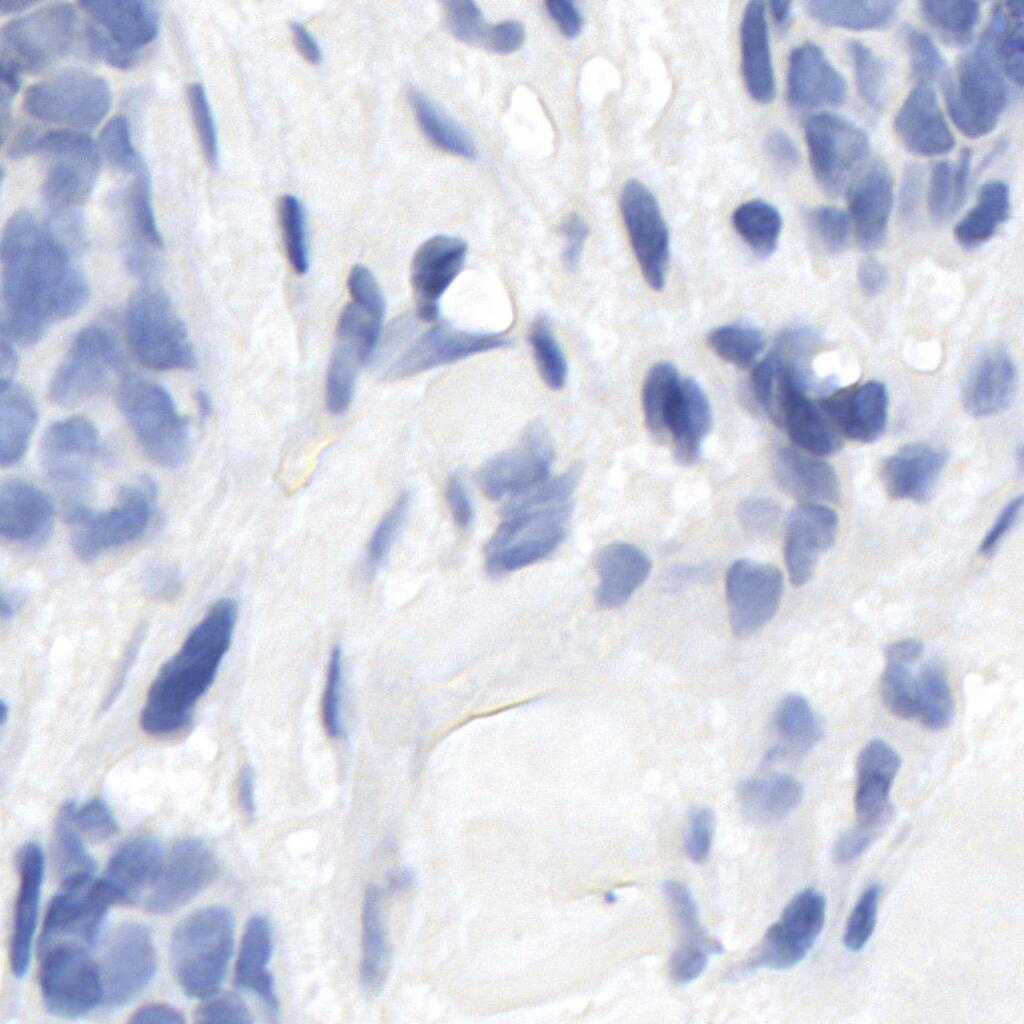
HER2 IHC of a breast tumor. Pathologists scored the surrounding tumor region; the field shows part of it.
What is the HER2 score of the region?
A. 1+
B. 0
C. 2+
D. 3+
B. 0